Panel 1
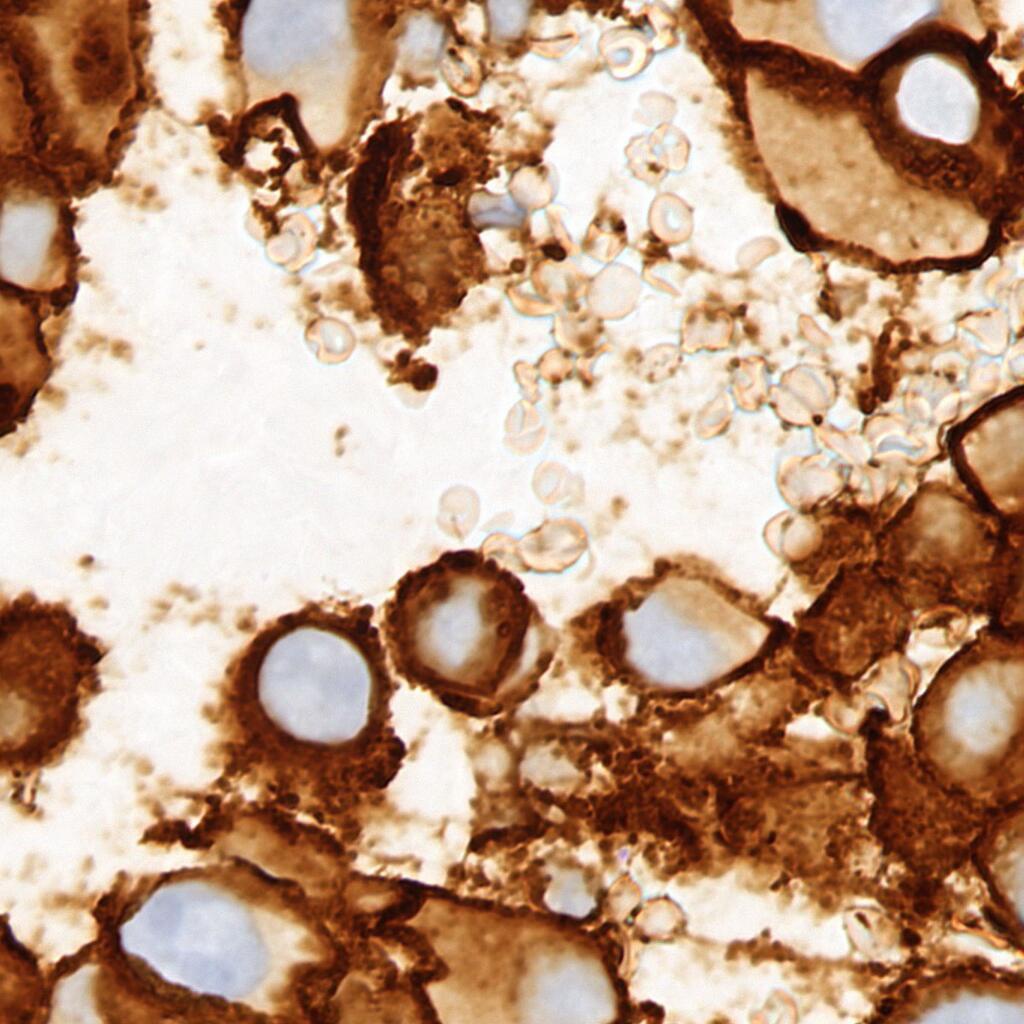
Breast carcinoma, HER2 immunostain.
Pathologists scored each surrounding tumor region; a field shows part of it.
Region's HER2 IHC score: 3+
Interpretation: positive
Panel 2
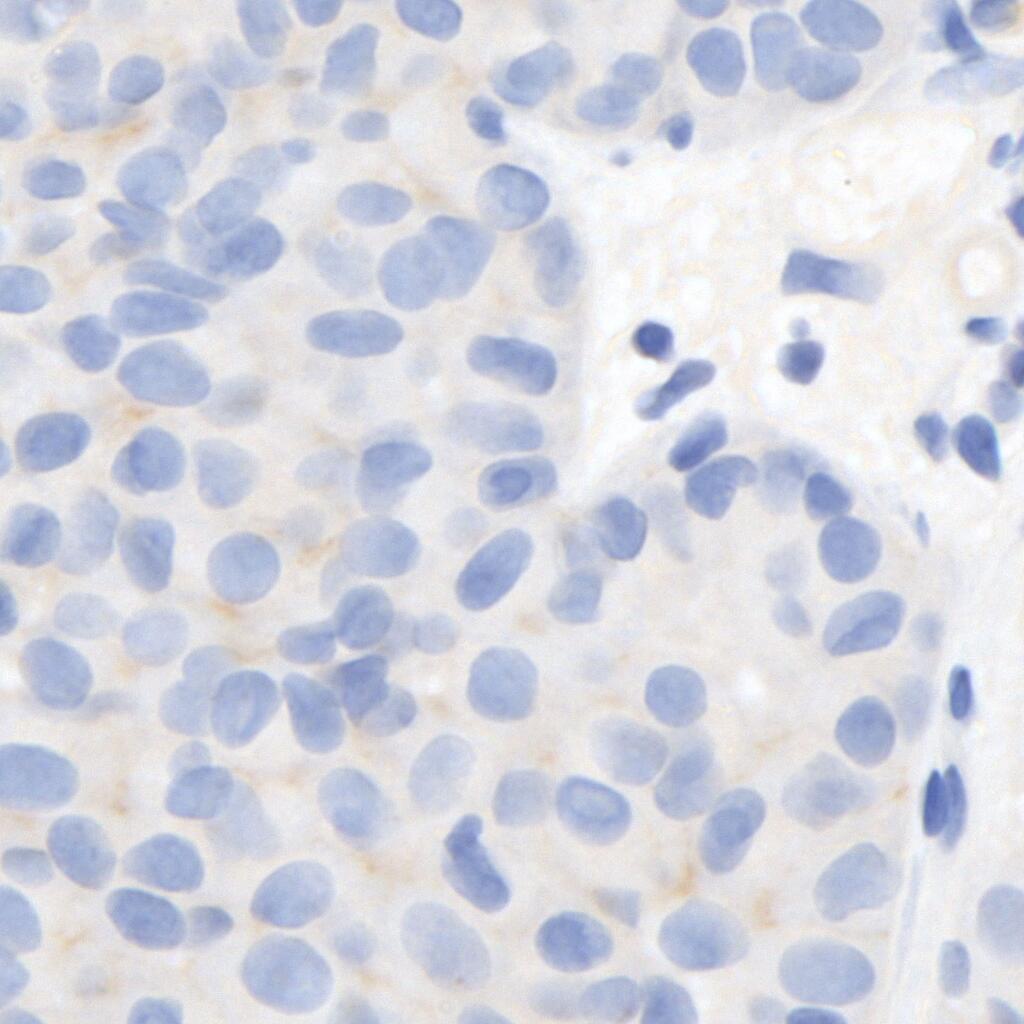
IHC score of the tumor region: 0
Interpretation: negative
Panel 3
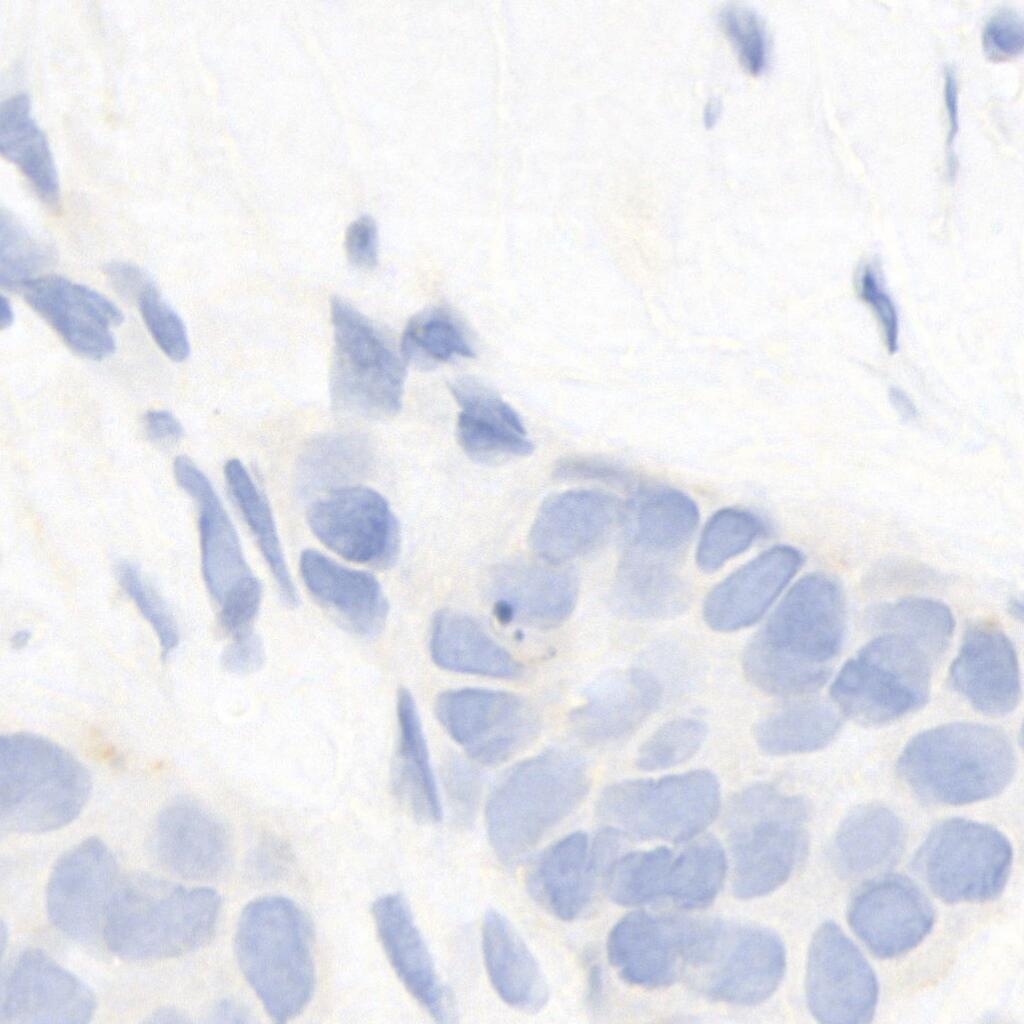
HER2 score of the region: 0
Interpretation: negative